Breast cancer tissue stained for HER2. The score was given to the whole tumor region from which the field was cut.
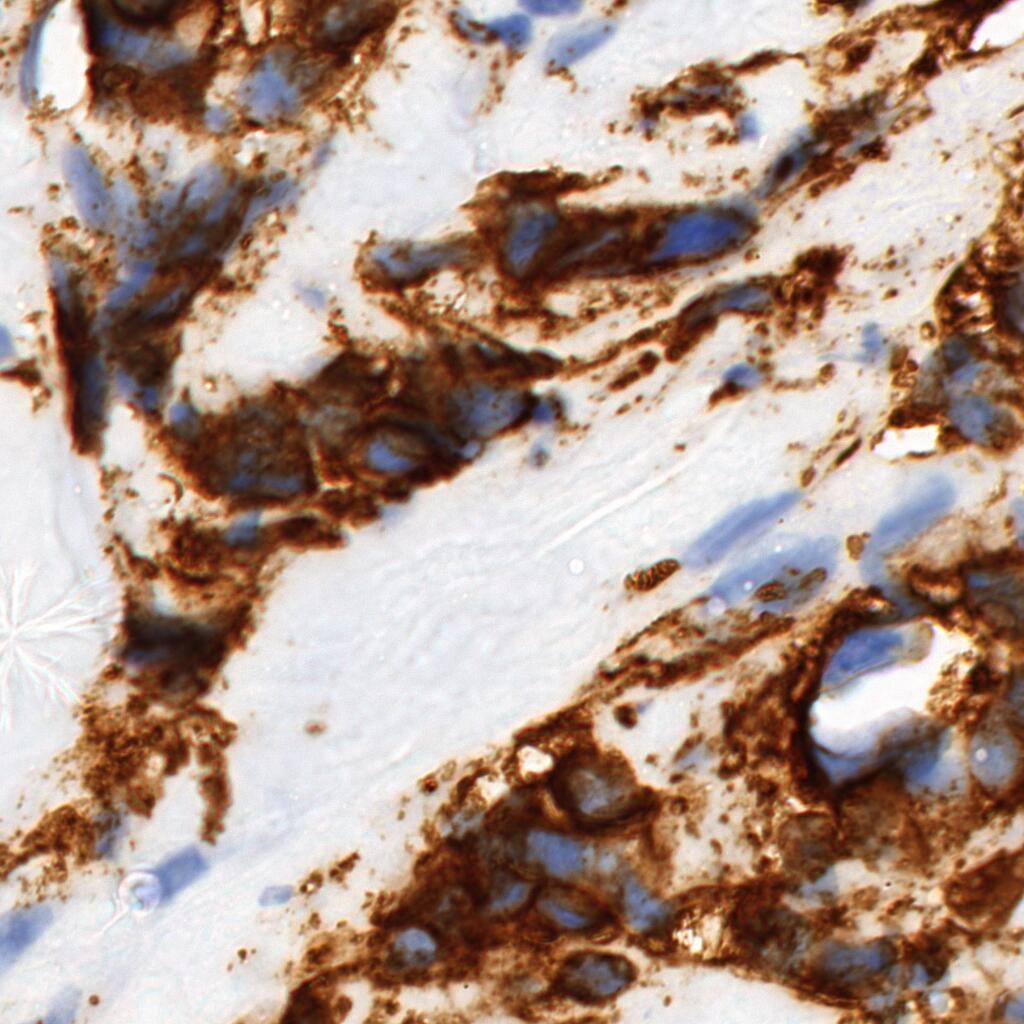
{"region_her2_score": "3+", "interpretation": "positive"}